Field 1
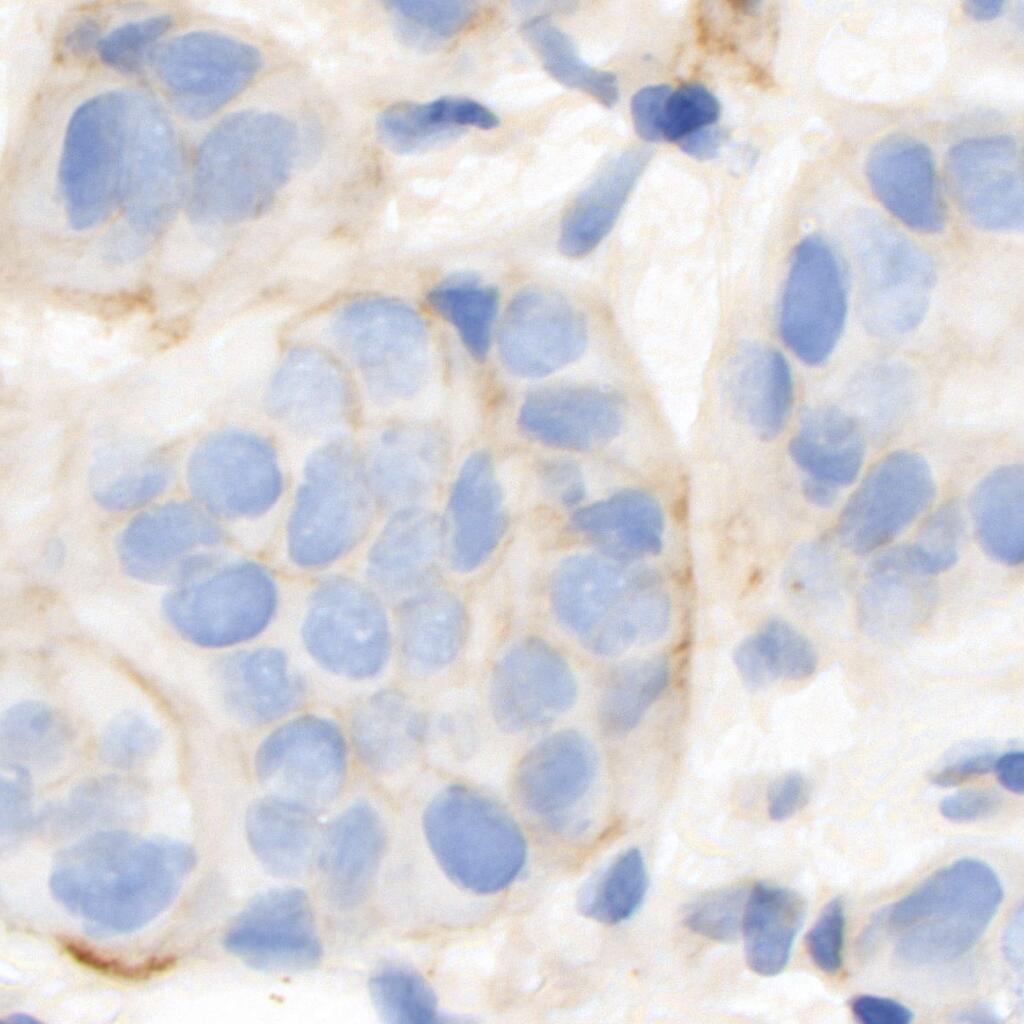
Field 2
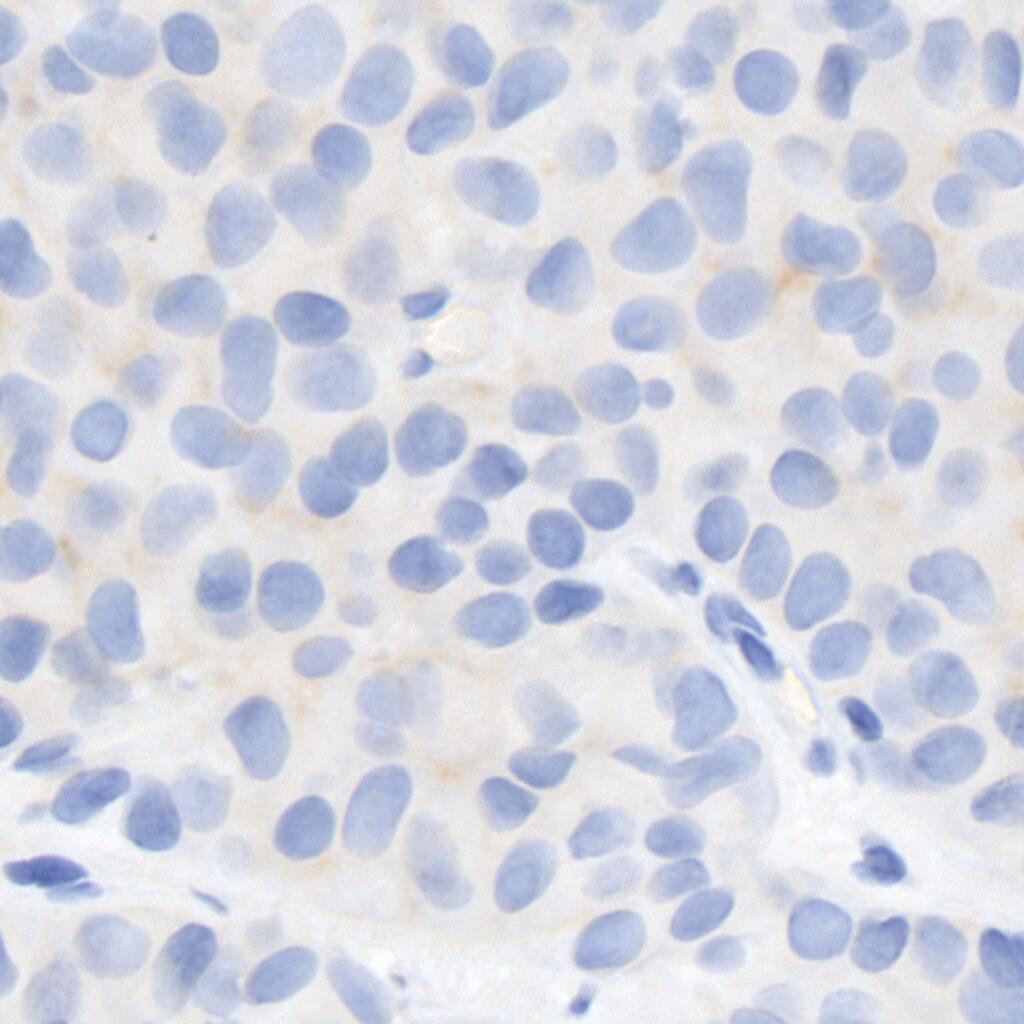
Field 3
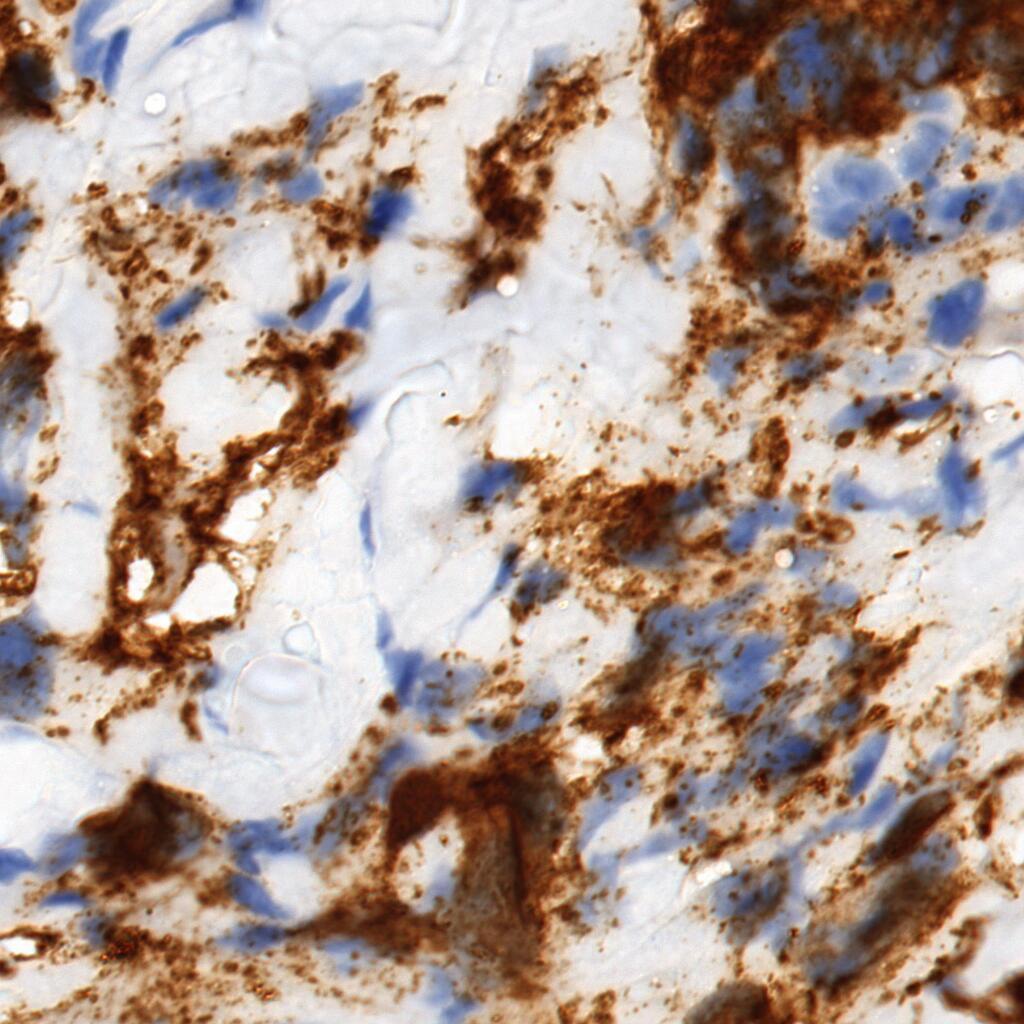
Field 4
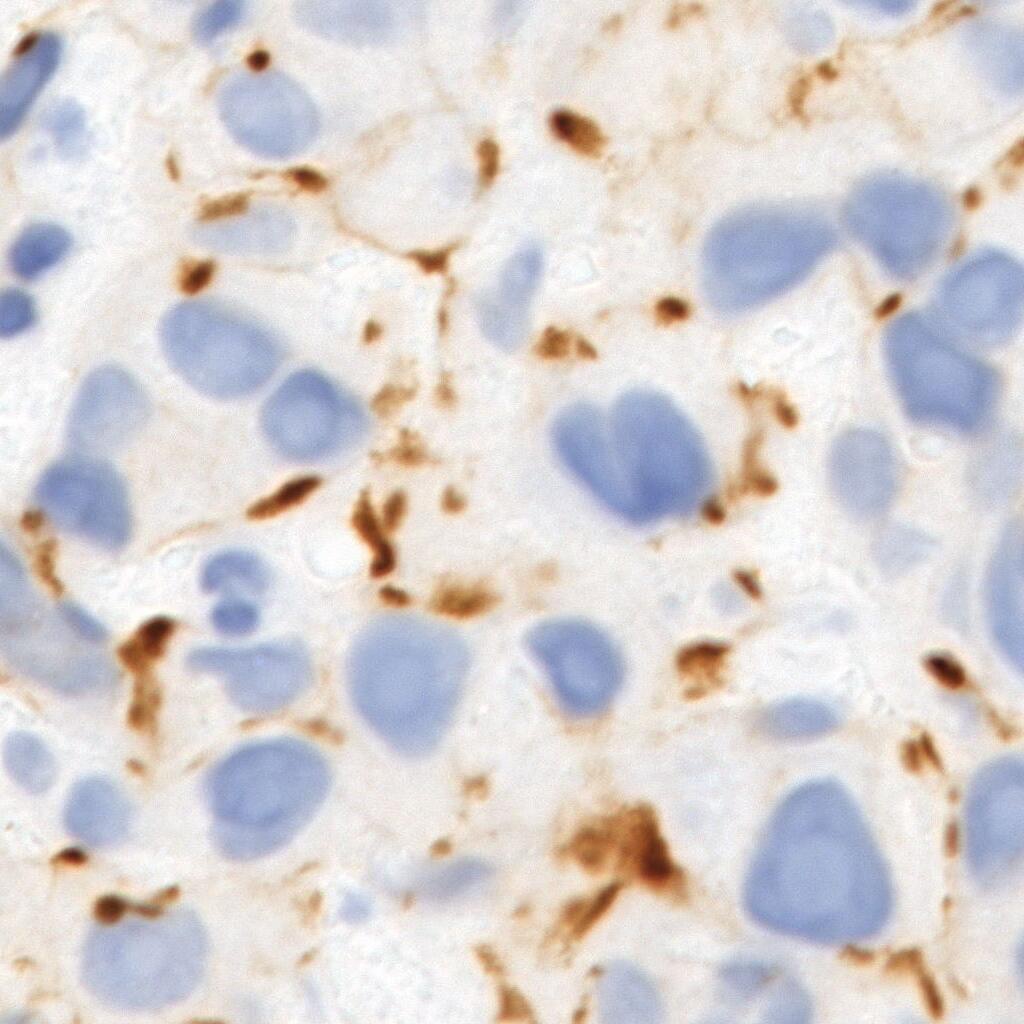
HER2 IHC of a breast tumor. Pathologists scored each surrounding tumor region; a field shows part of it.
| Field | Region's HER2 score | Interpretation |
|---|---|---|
| 1 | 1+ | negative |
| 2 | 0 | negative |
| 3 | 3+ | positive |
| 4 | 1+ | negative |